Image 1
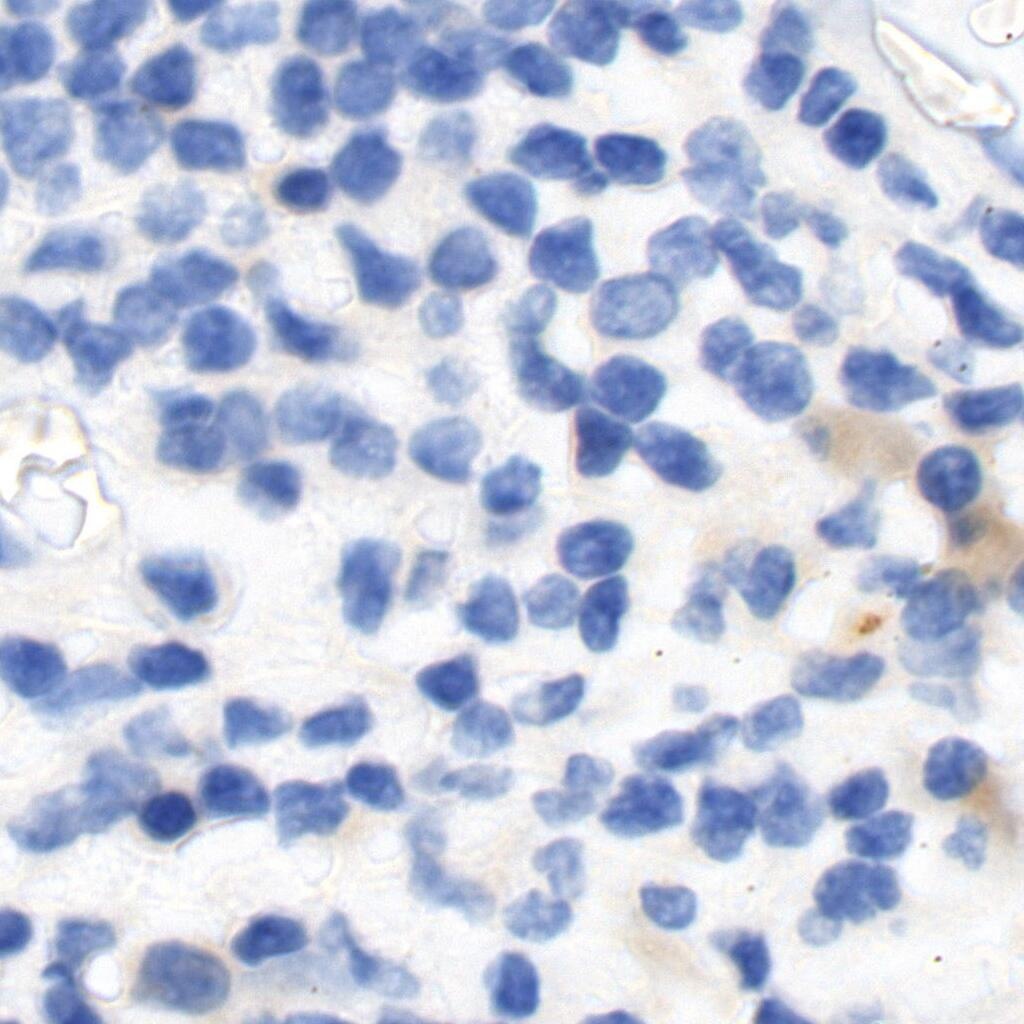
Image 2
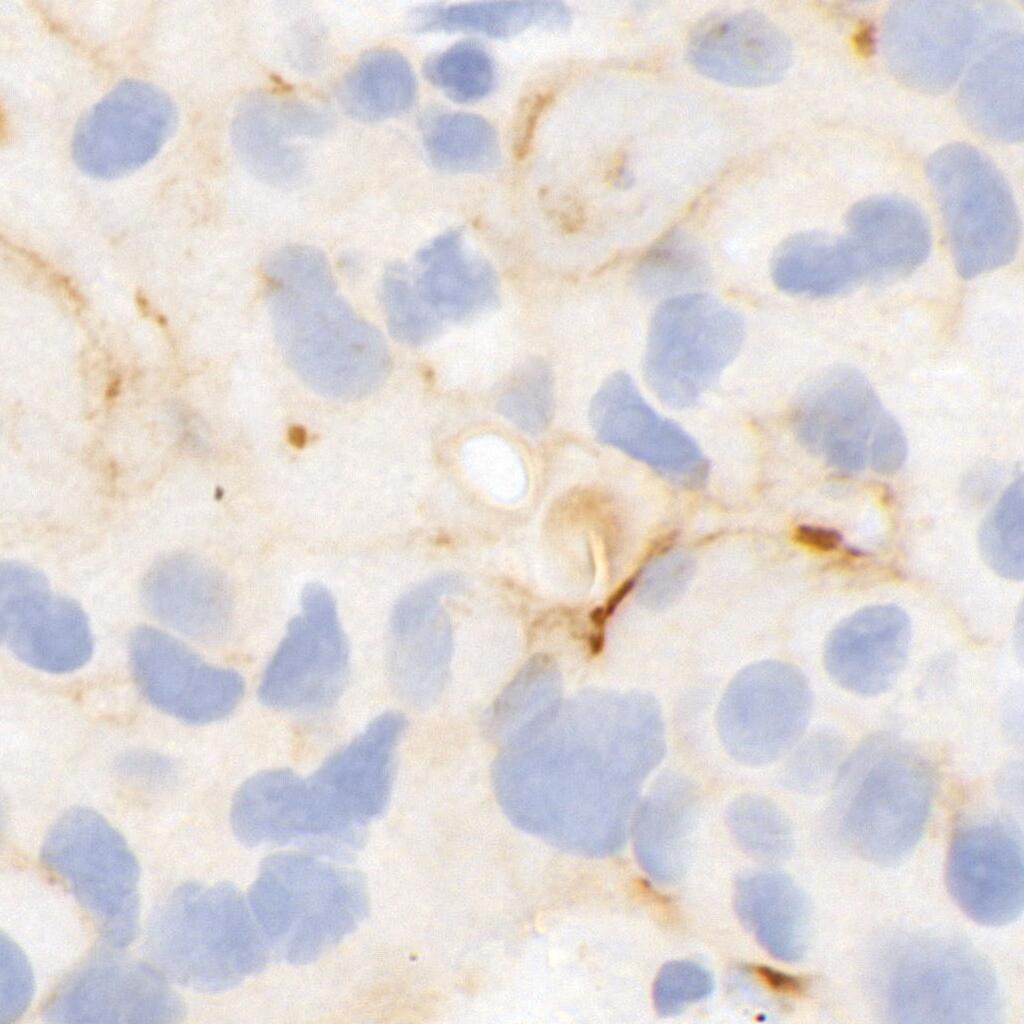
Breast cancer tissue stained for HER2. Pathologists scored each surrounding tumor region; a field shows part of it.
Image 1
IHC score of the tumor region: 0, negative.
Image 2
IHC score of the tumor region: 1+, negative.